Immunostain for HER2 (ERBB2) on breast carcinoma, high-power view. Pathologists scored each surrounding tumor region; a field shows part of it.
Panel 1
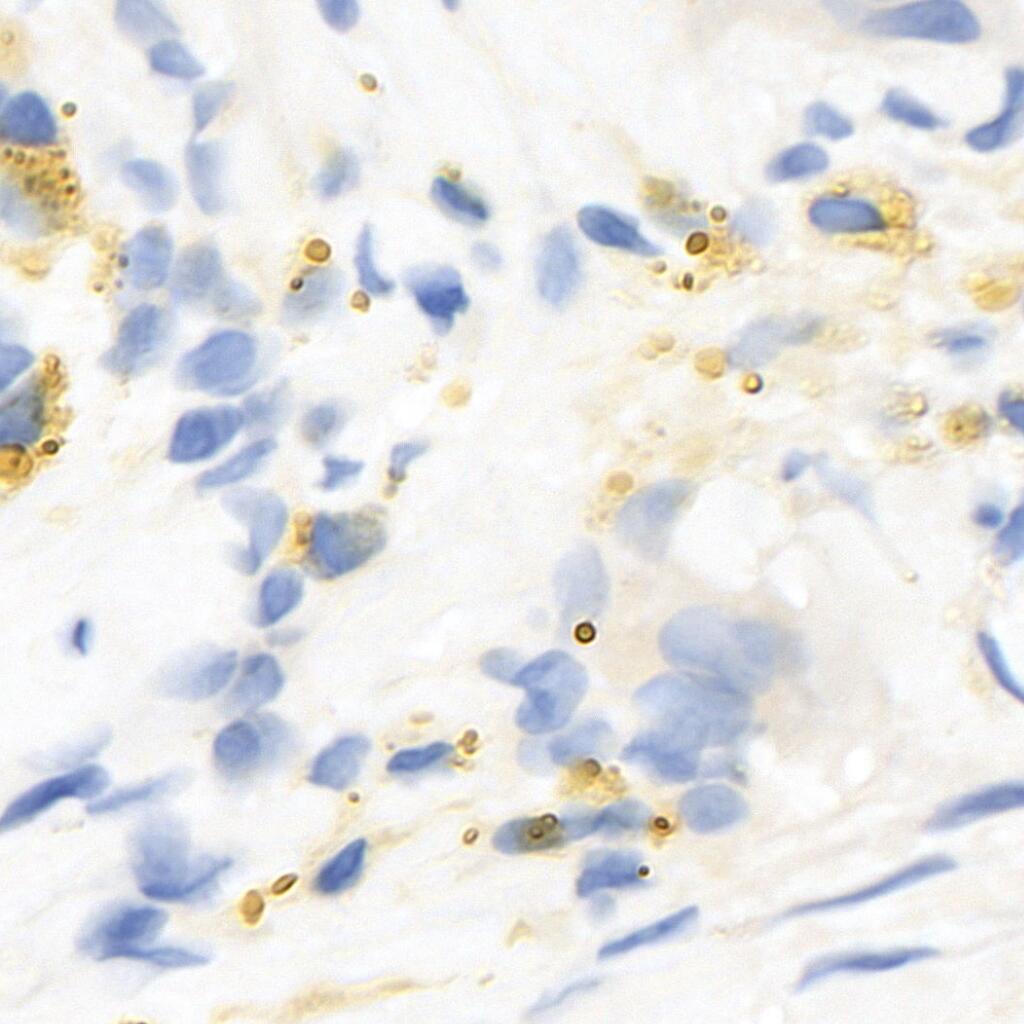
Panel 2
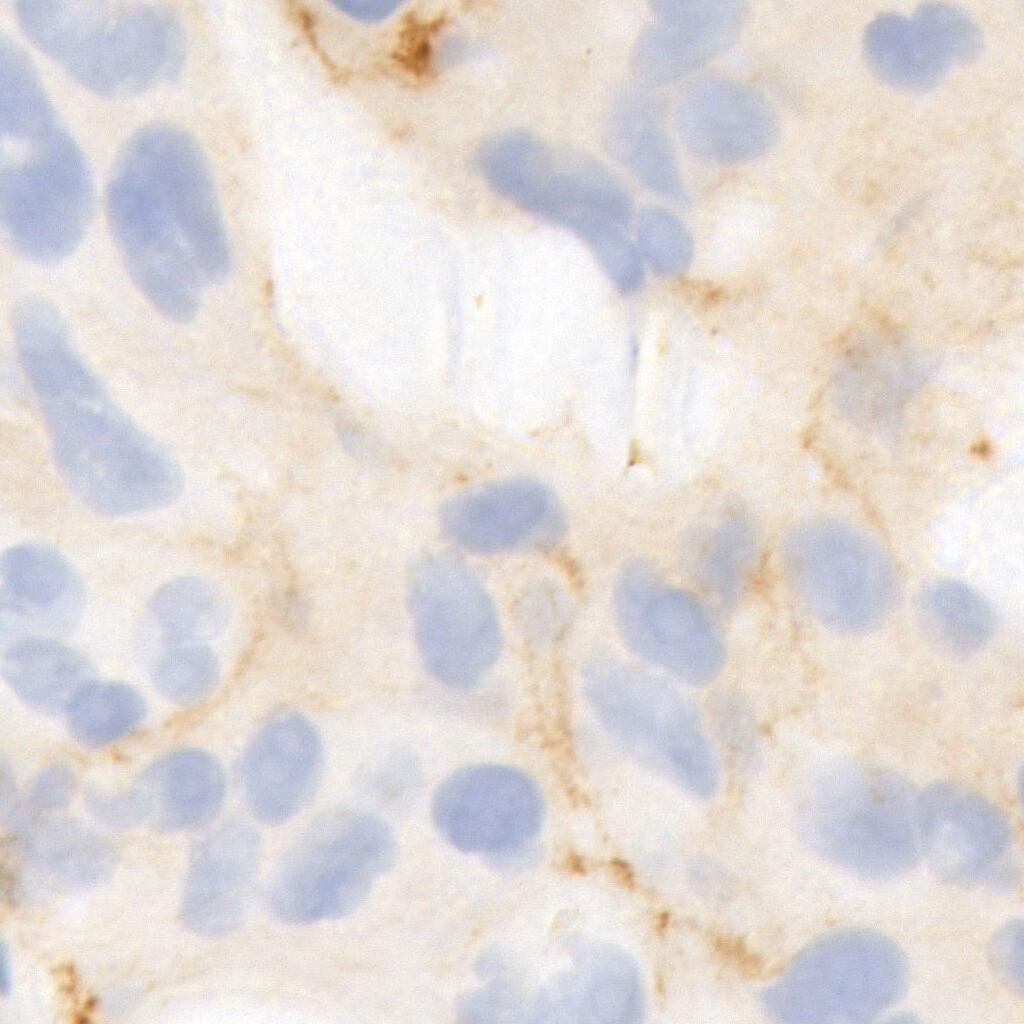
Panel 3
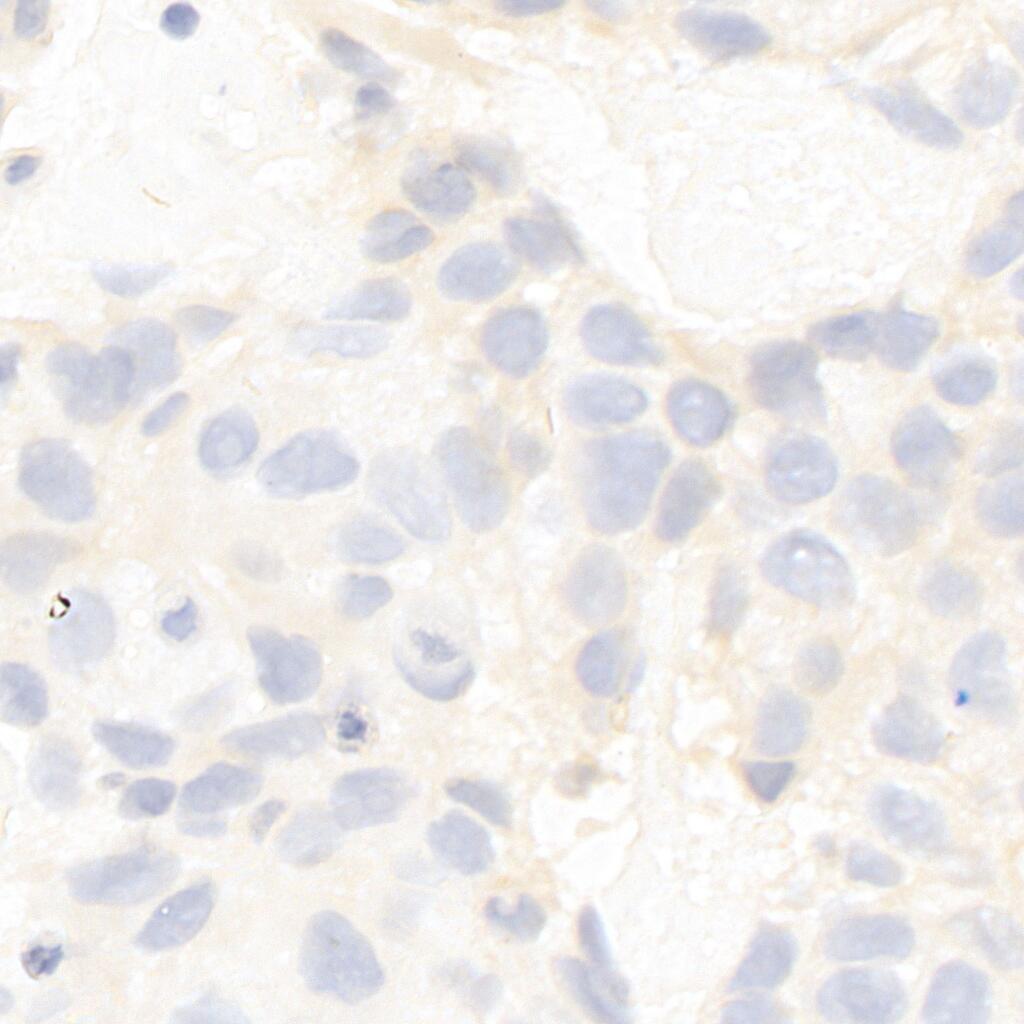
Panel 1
IHC score of the tumor region: 0 (negative).
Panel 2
HER2 score of the region: 1+, negative.
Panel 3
HER2 score of the region: 0, negative.